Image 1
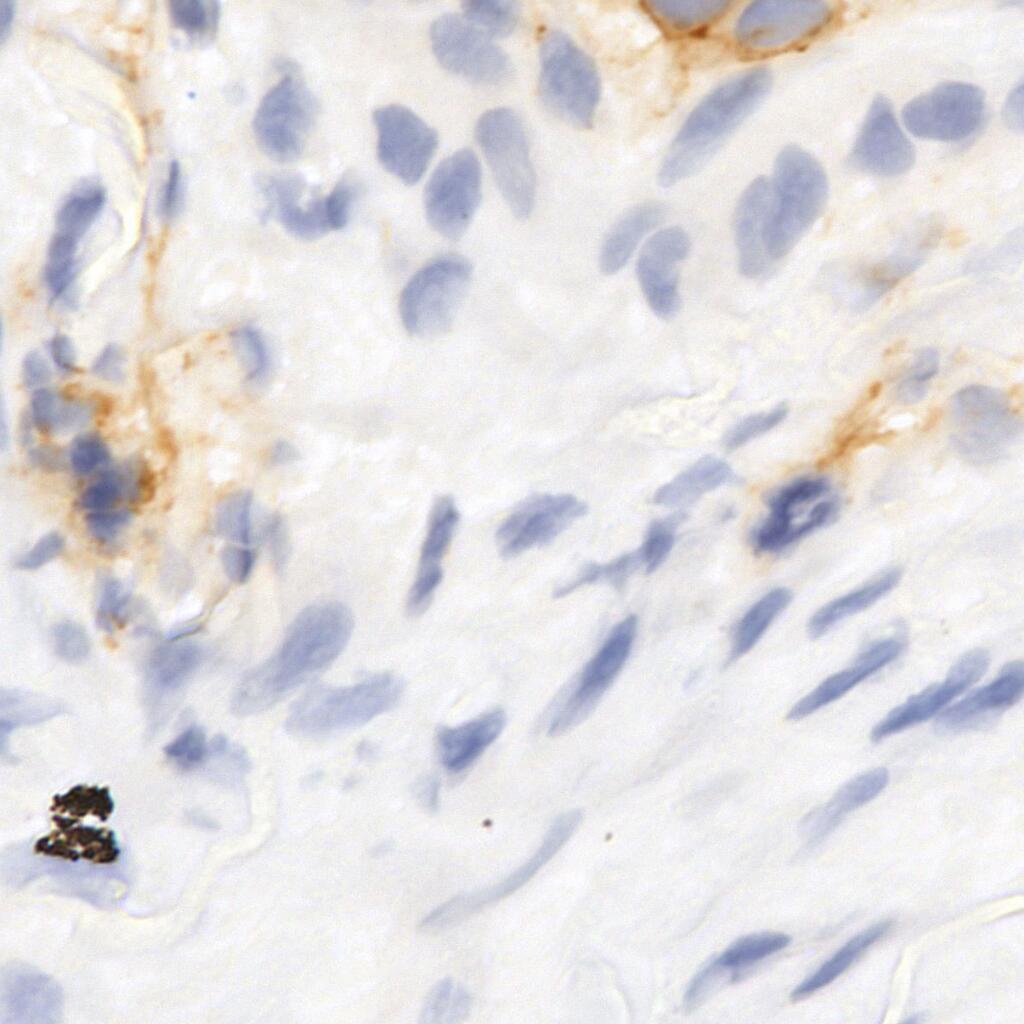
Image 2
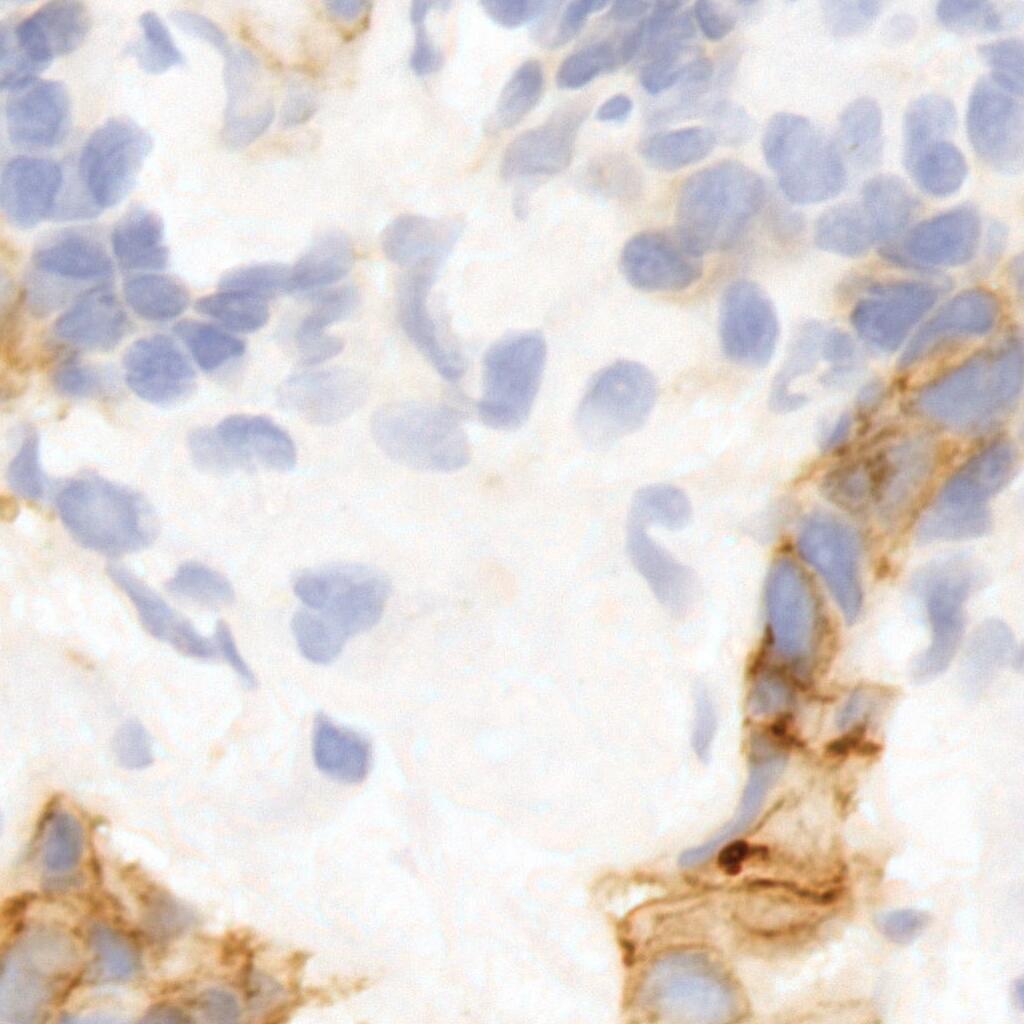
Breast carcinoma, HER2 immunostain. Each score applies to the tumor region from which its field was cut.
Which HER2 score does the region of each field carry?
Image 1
The region is negative for HER2 by immunohistochemistry (score 1+).
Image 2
Region's HER2 IHC score: 1+ (negative).